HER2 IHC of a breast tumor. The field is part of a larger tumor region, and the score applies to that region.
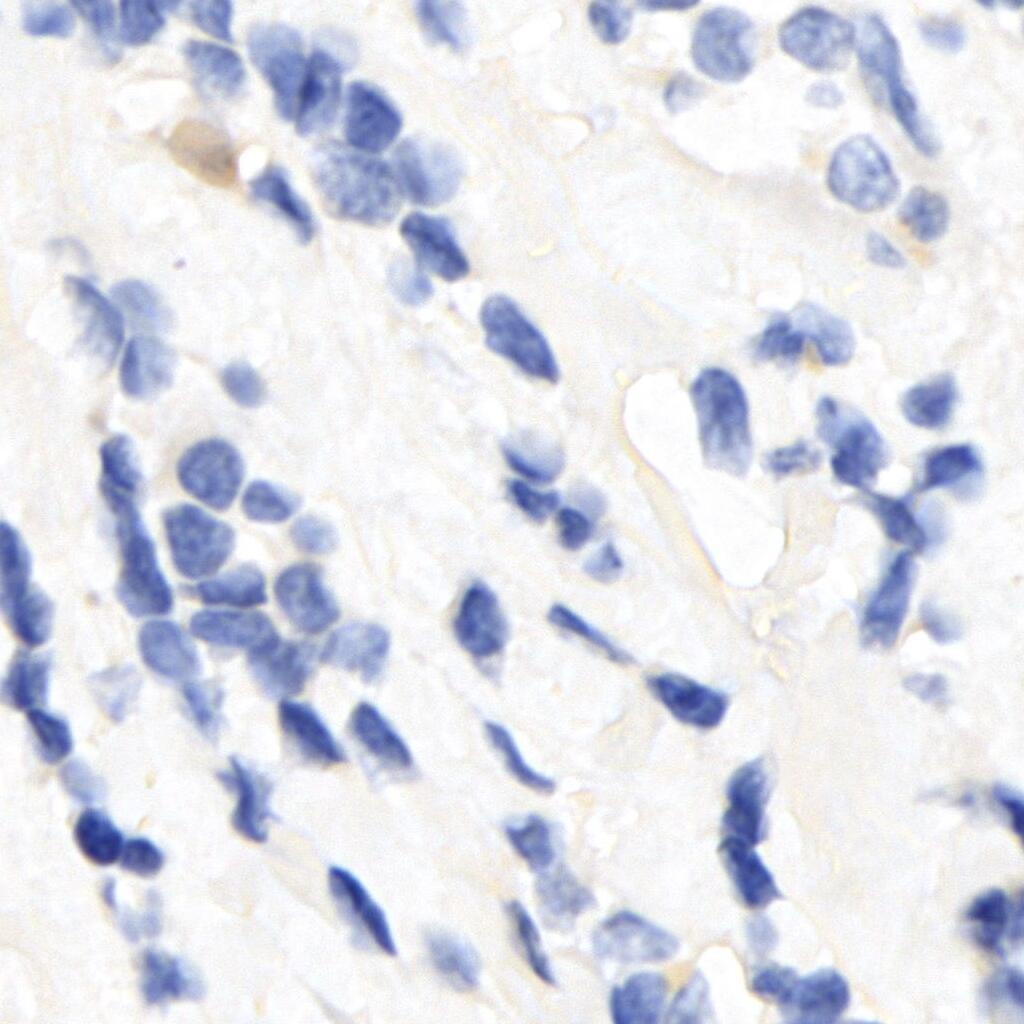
HER2 score of the region: 0
Interpretation: negative